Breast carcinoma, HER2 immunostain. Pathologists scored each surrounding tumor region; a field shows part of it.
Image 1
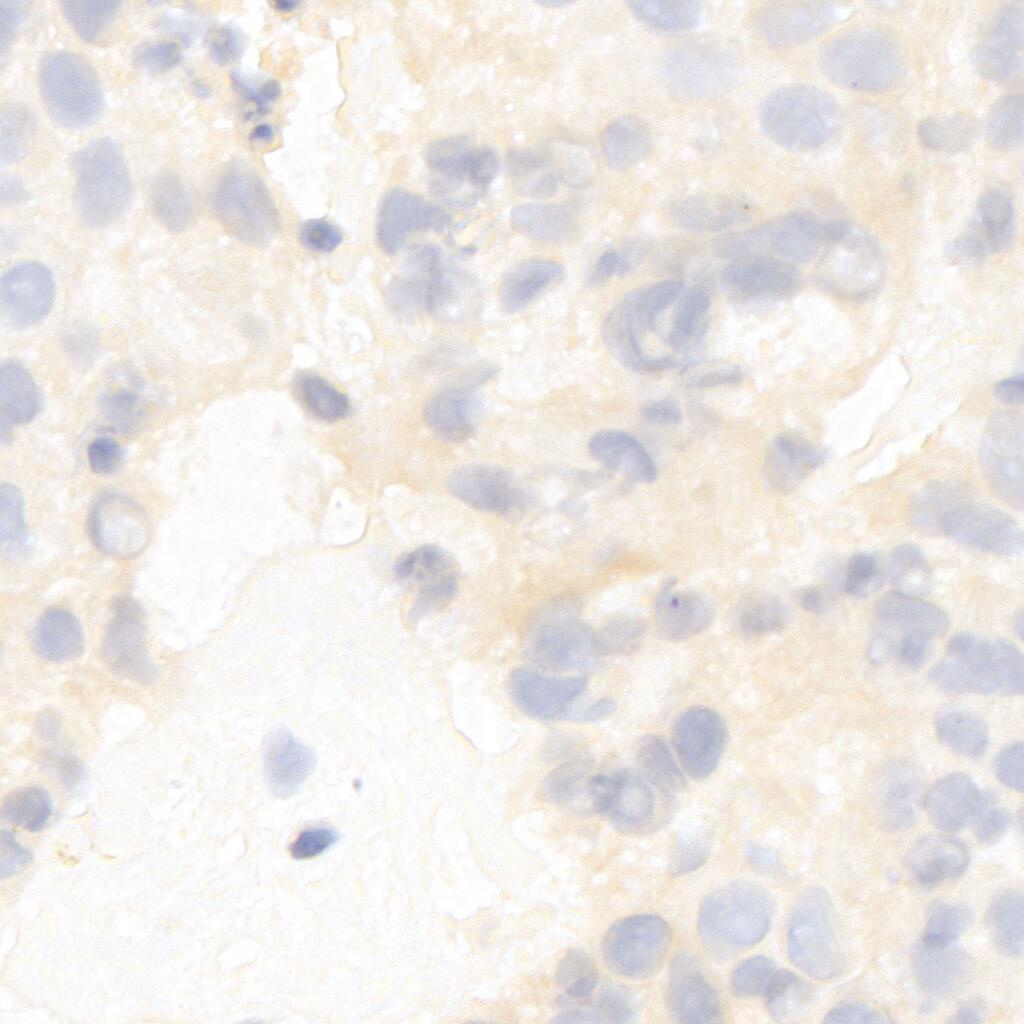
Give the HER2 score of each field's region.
Region's HER2 IHC score: 0, negative.
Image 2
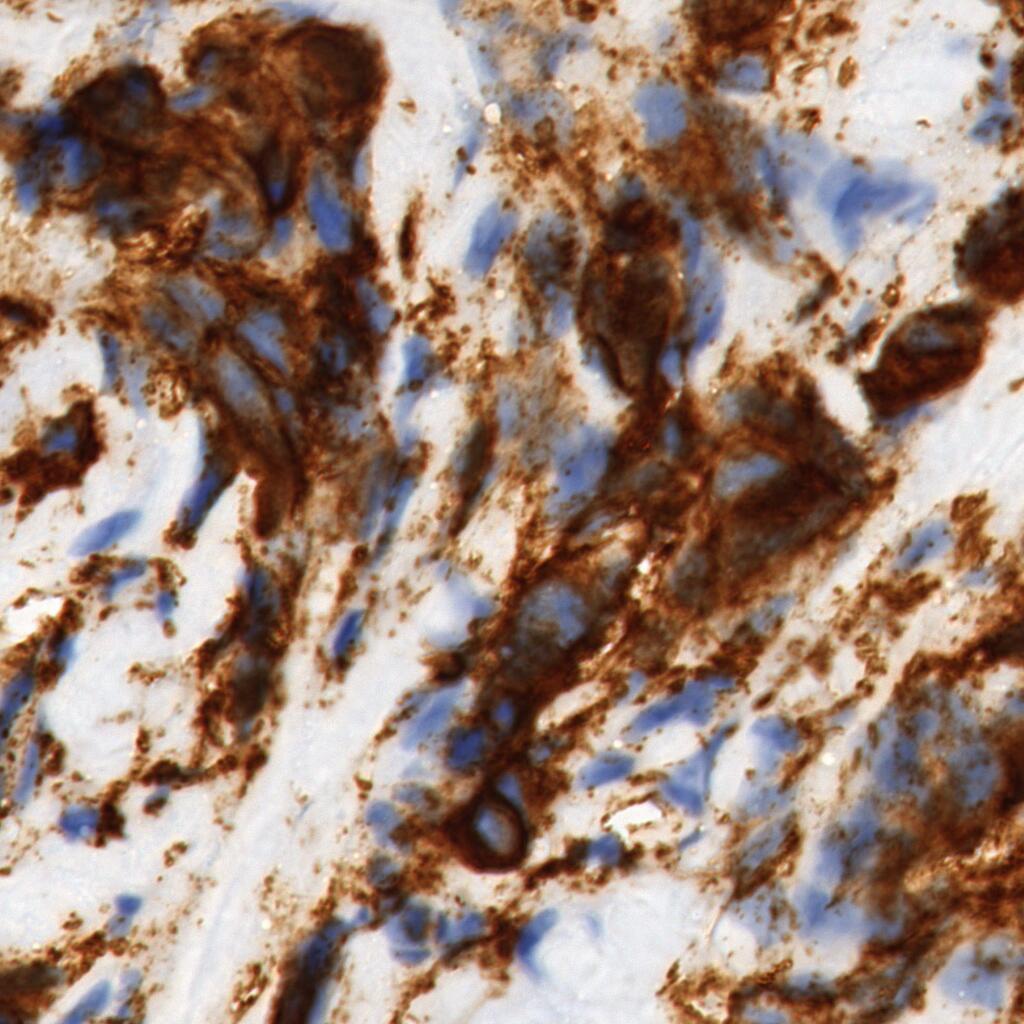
The region scores 3+, a score defined as strong, complete circumferential membrane staining in more than 10% of tumor cells. The result is positive.